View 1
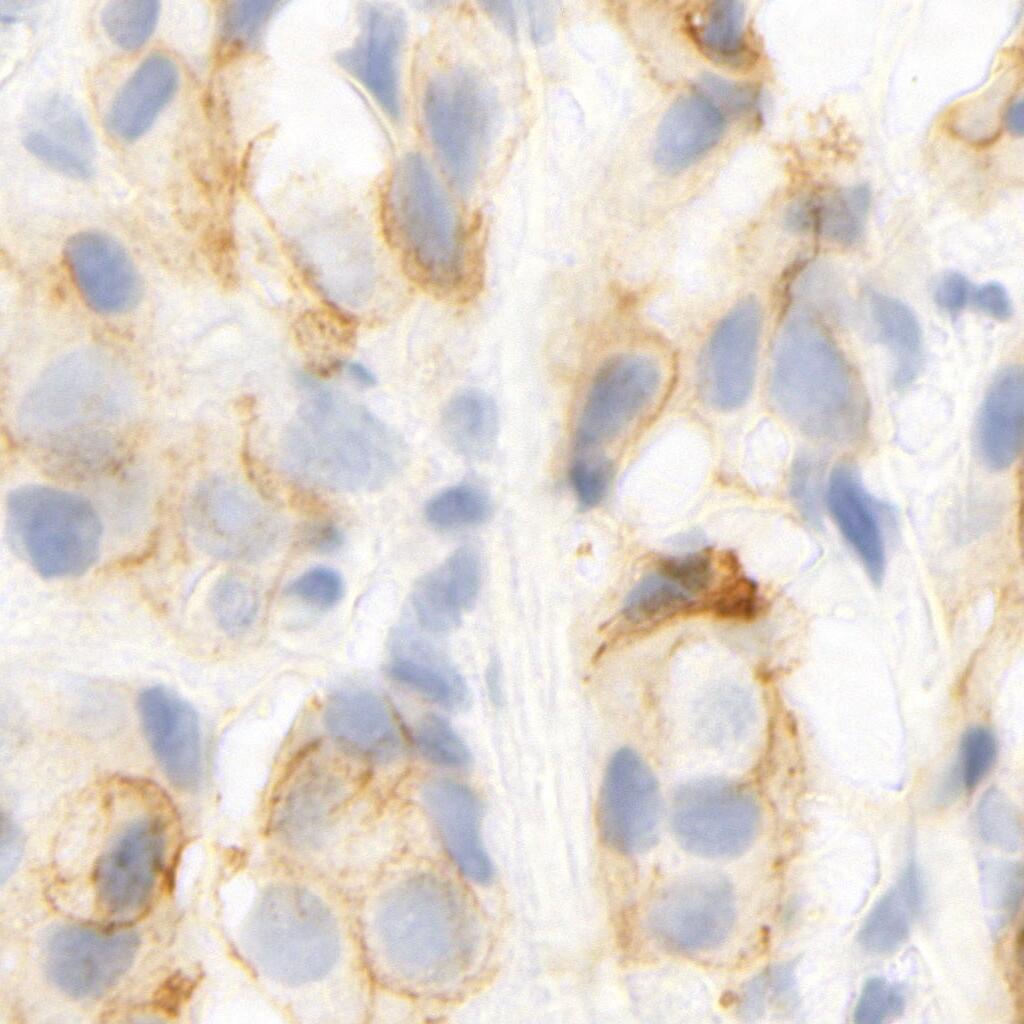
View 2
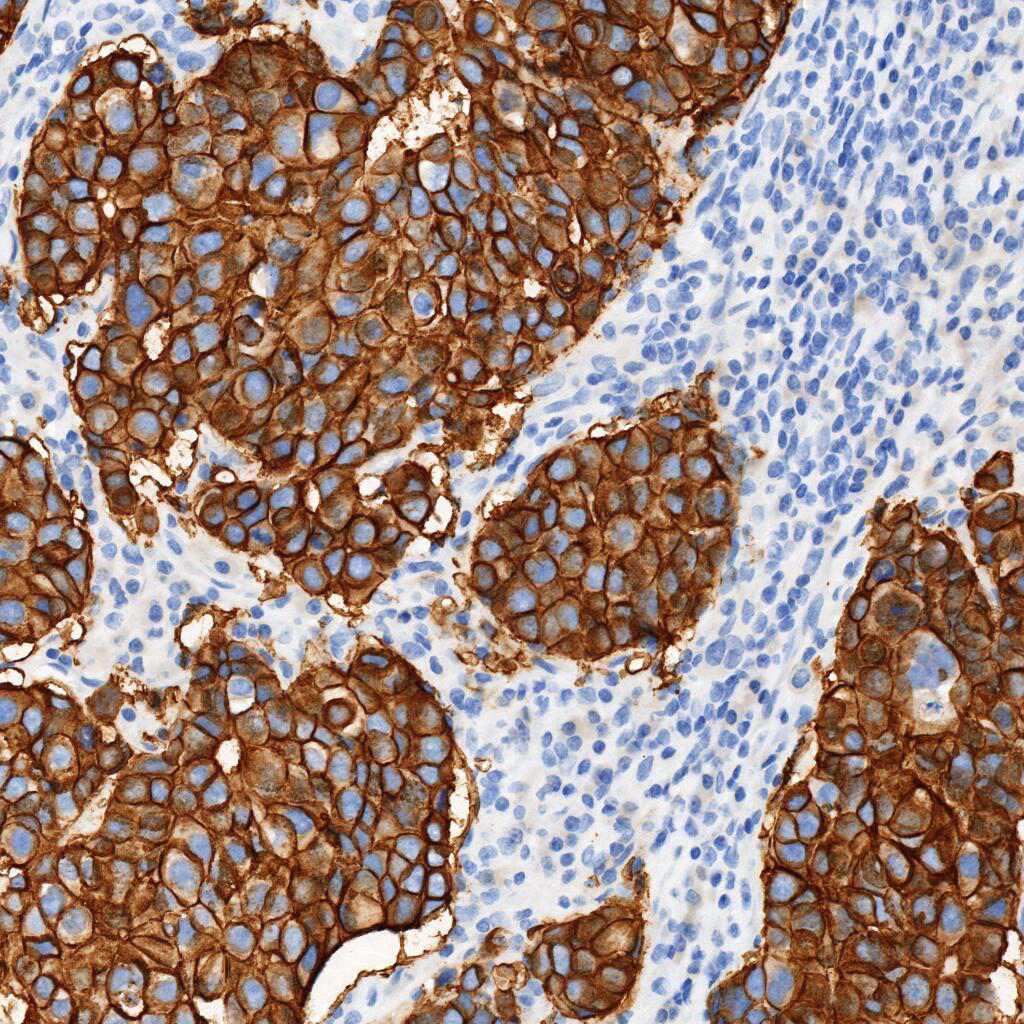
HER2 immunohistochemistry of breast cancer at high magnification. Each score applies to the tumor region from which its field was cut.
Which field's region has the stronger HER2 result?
The region of View 2 (3+) scores higher than the region of View 1 (1+).
View 1: negative.
View 2: positive.